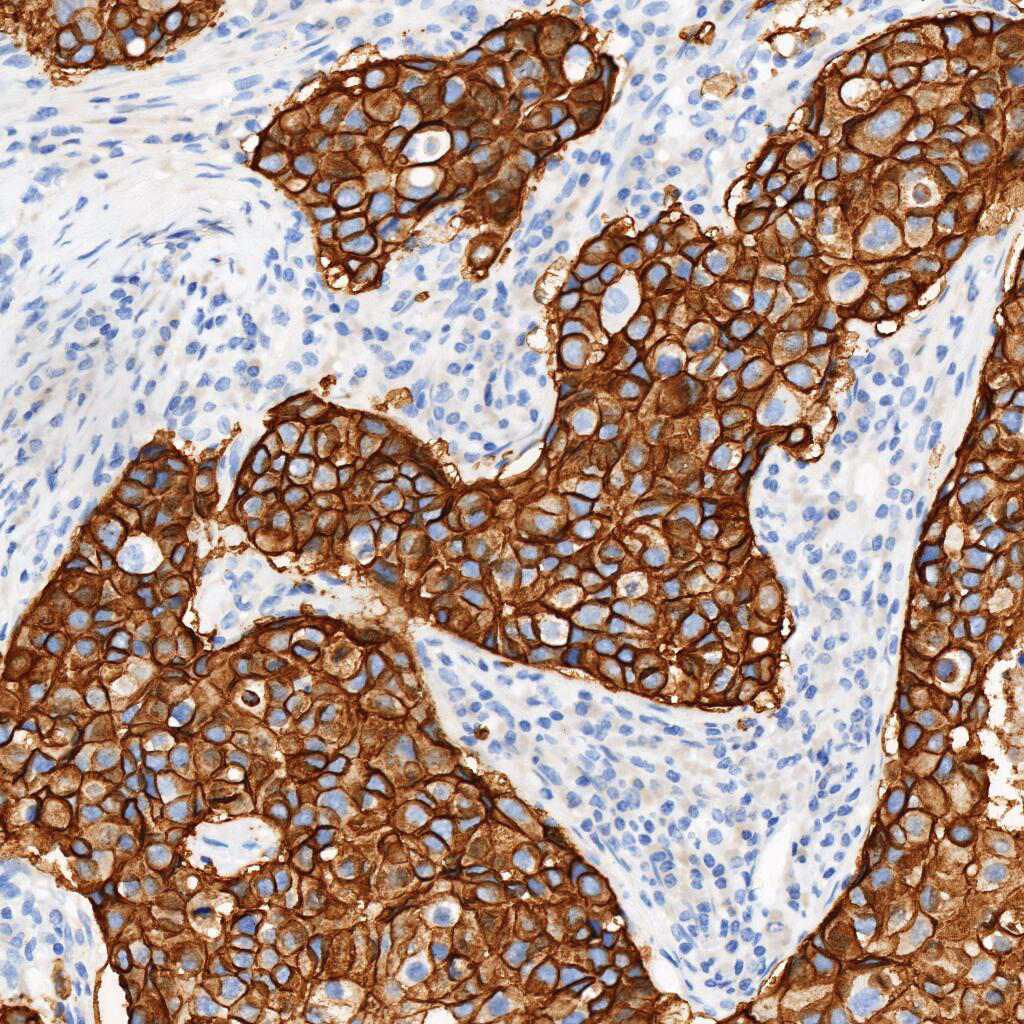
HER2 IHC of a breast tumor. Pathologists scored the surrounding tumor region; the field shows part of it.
HER2 score of the region: 3+ (positive).